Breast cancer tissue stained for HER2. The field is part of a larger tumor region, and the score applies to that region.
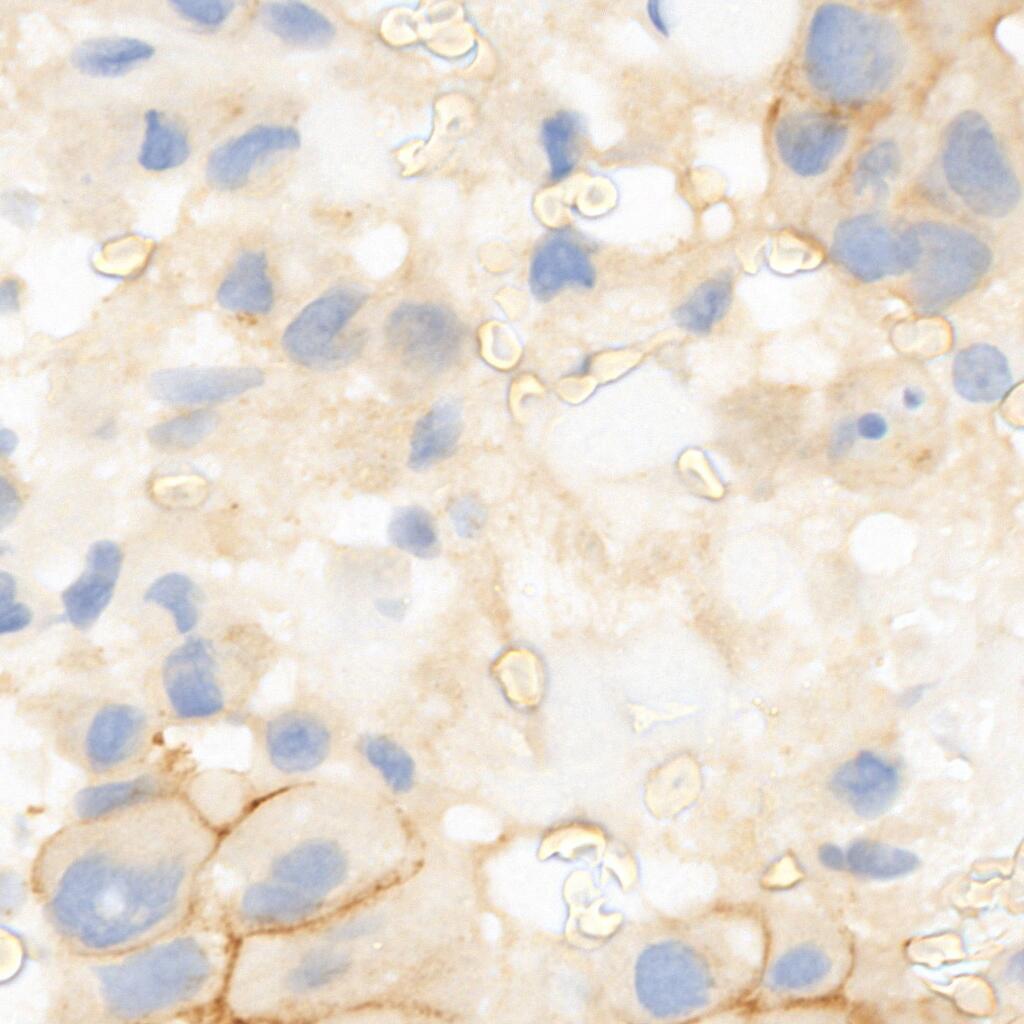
IHC score of the tumor region: 1+
Interpretation: negative